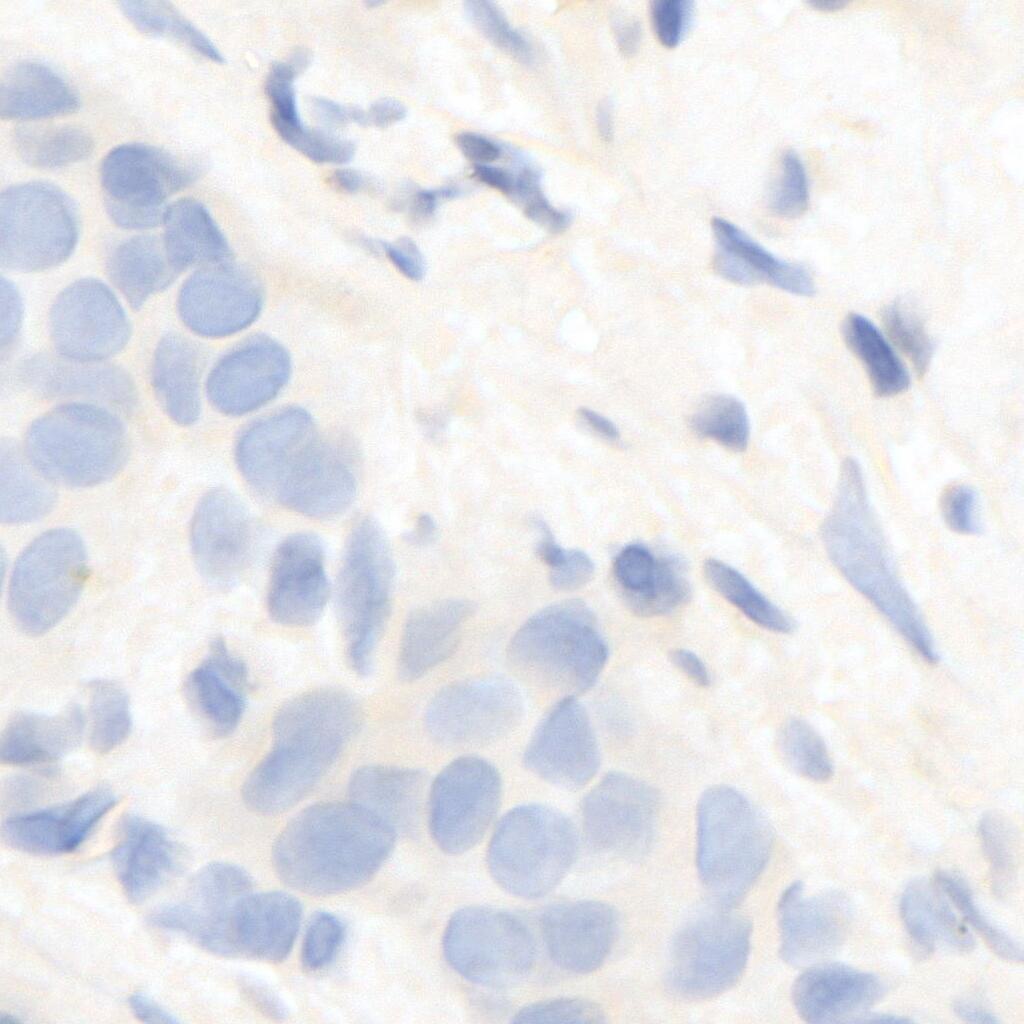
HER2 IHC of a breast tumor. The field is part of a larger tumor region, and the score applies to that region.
IHC score of the tumor region: 0
Interpretation: negative